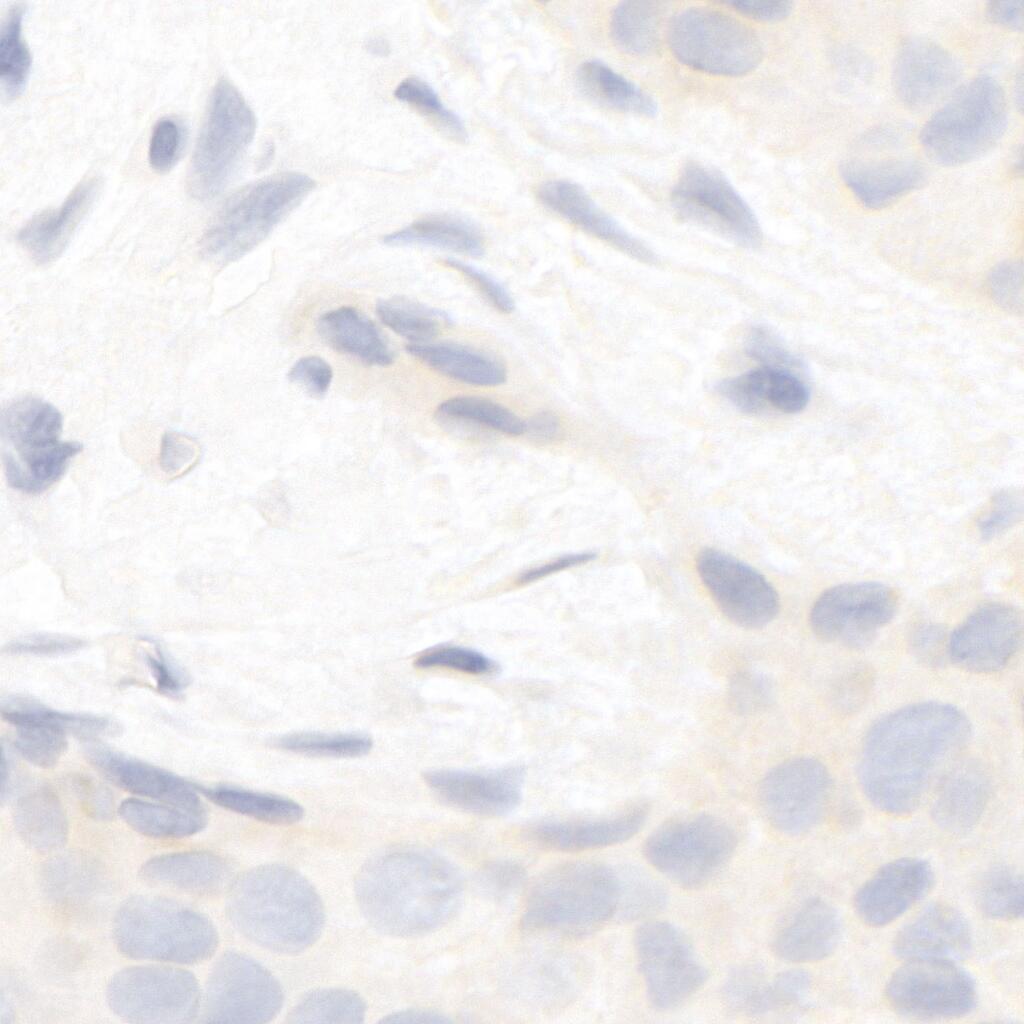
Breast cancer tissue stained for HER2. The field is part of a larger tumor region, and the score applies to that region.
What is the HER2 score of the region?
IHC score of the tumor region: 0 (negative).